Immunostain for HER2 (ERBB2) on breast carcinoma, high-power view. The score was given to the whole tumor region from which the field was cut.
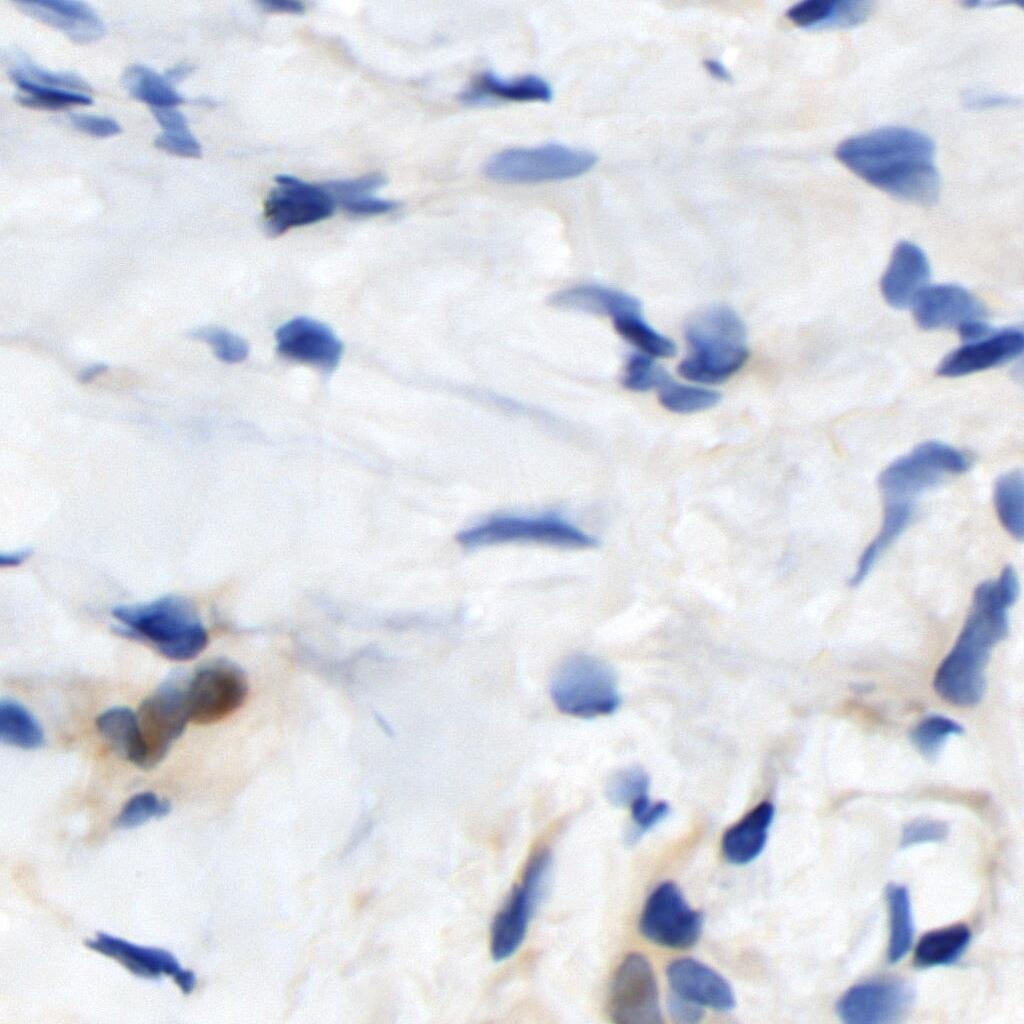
{"region_her2_ihc_score": "0", "interpretation": "negative"}